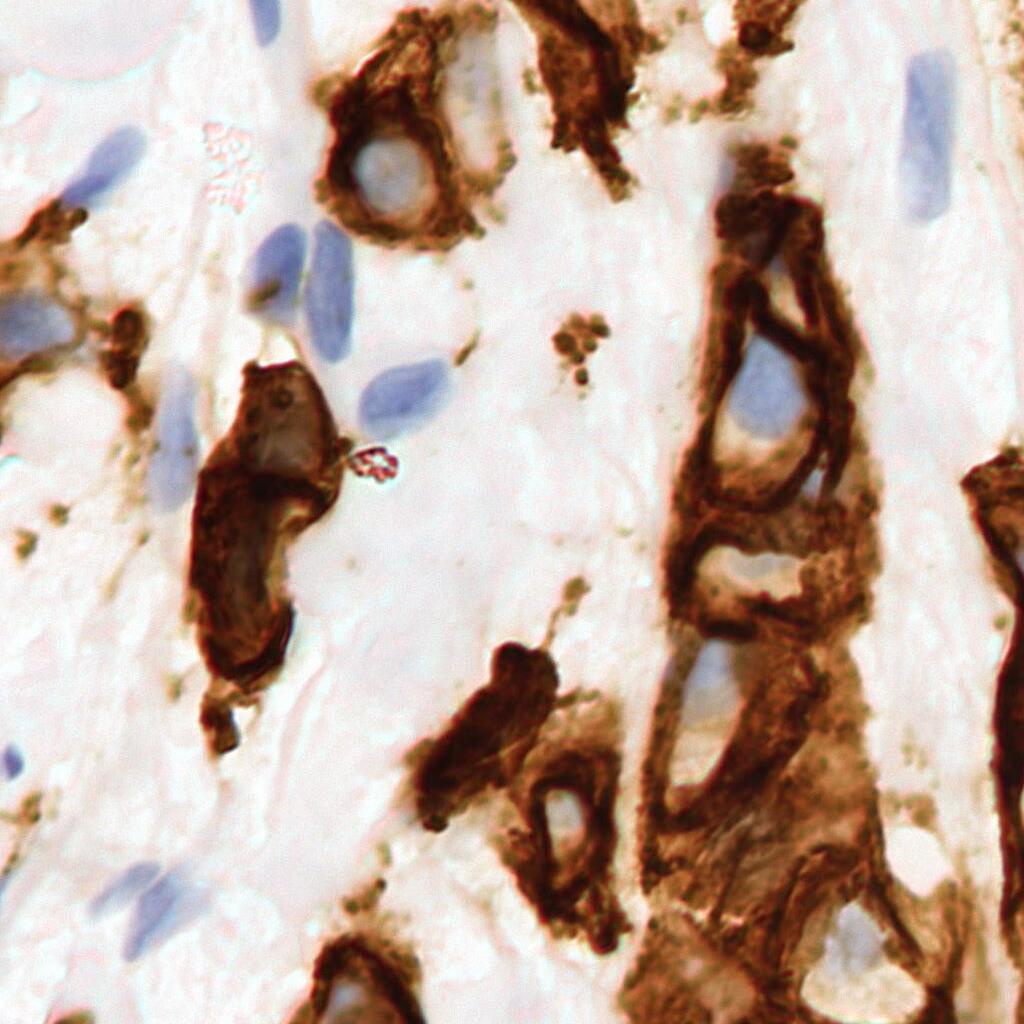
Breast cancer tissue stained for HER2.
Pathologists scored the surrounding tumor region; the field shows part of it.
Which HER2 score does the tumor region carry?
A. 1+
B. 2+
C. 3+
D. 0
C. 3+